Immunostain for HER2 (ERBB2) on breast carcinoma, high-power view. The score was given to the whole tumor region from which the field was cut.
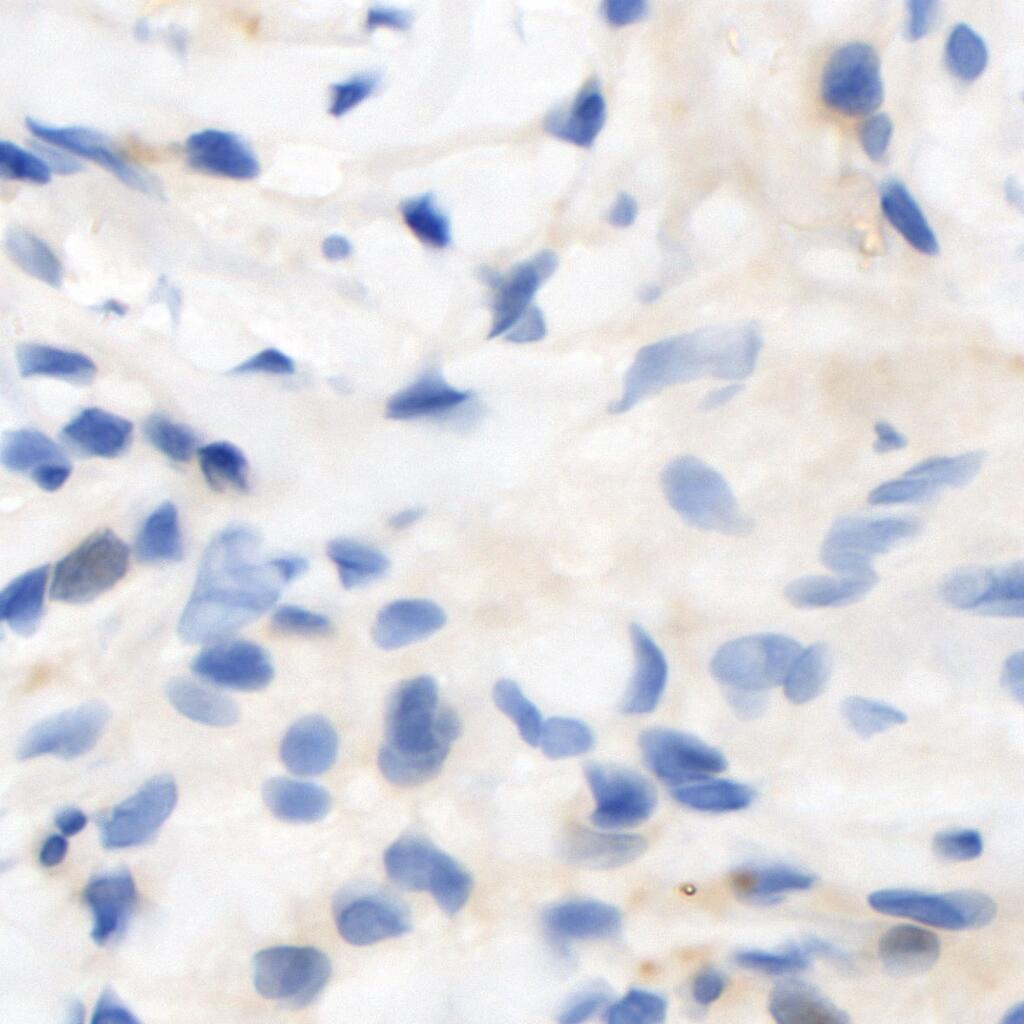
The region is negative for HER2 by immunohistochemistry (score 0).